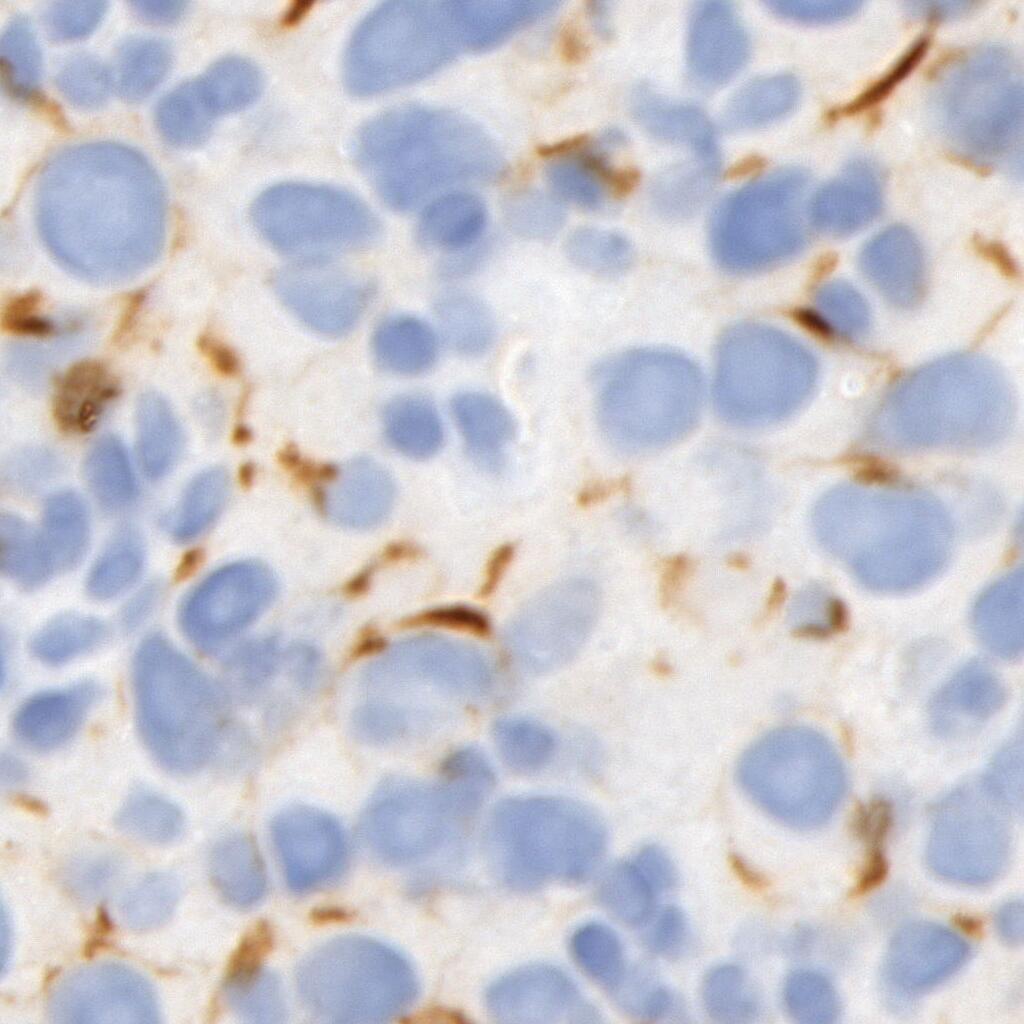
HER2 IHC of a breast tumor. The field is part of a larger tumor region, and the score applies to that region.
The region scores 1+, a score defined as faint or weak, incomplete membrane staining. The result is negative. A patient's HER2 score is read over the whole tumor, not one field.